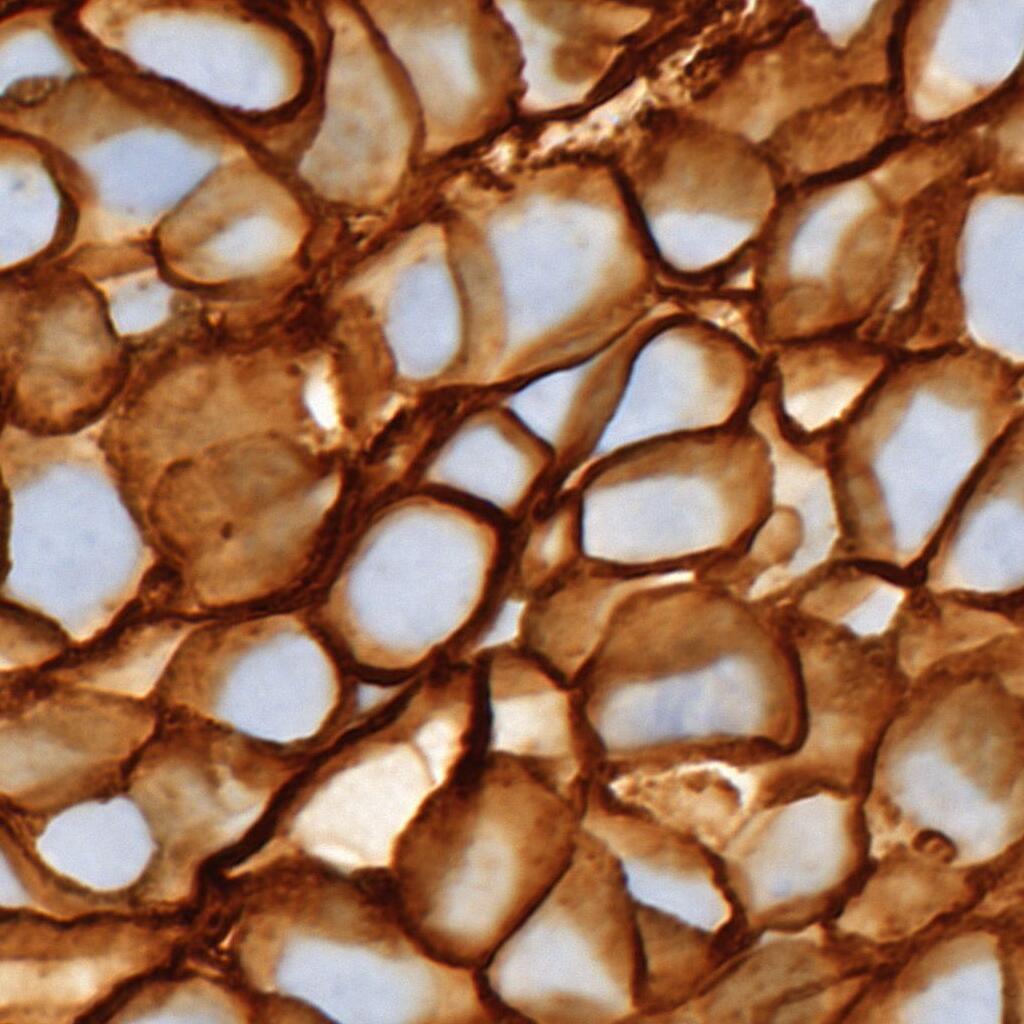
Breast carcinoma, HER2 immunostain.
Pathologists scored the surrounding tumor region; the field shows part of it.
{"region_her2_ihc_score": "3+", "interpretation": "positive"}